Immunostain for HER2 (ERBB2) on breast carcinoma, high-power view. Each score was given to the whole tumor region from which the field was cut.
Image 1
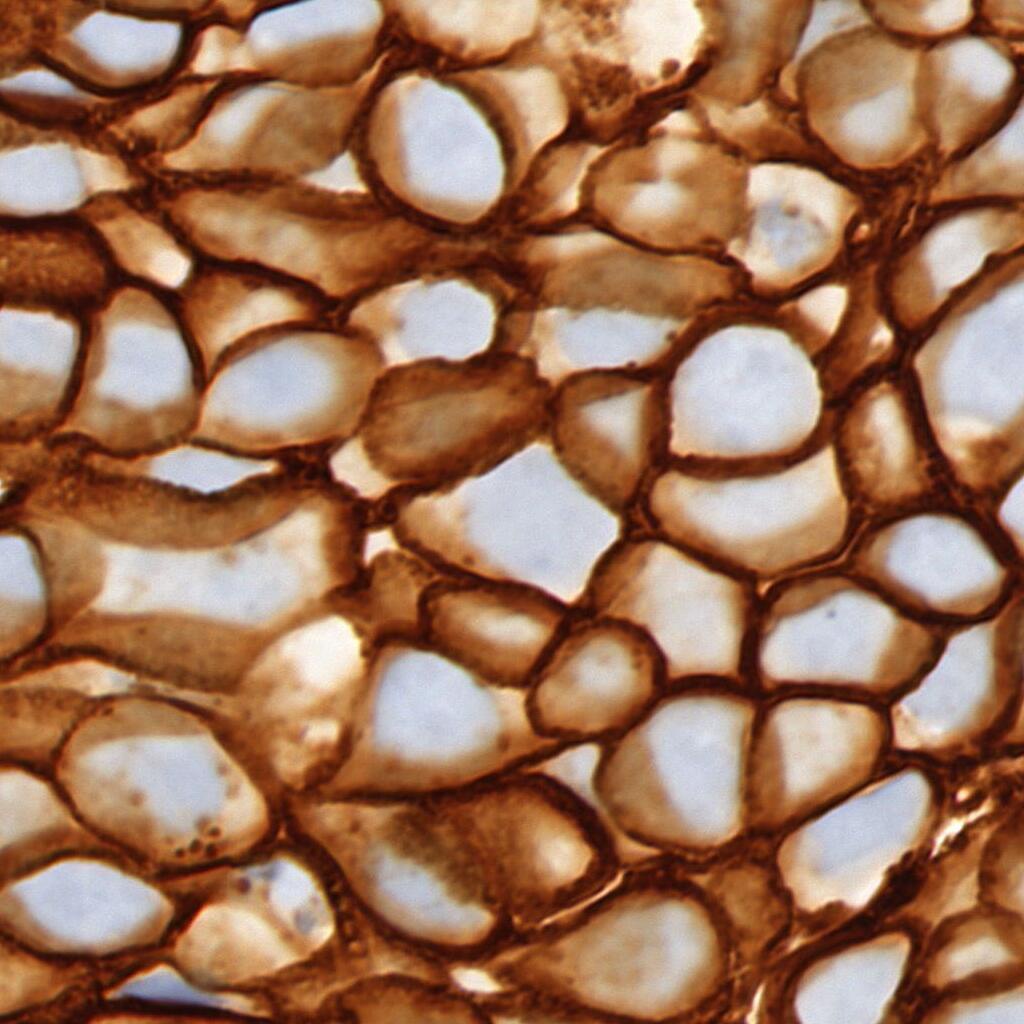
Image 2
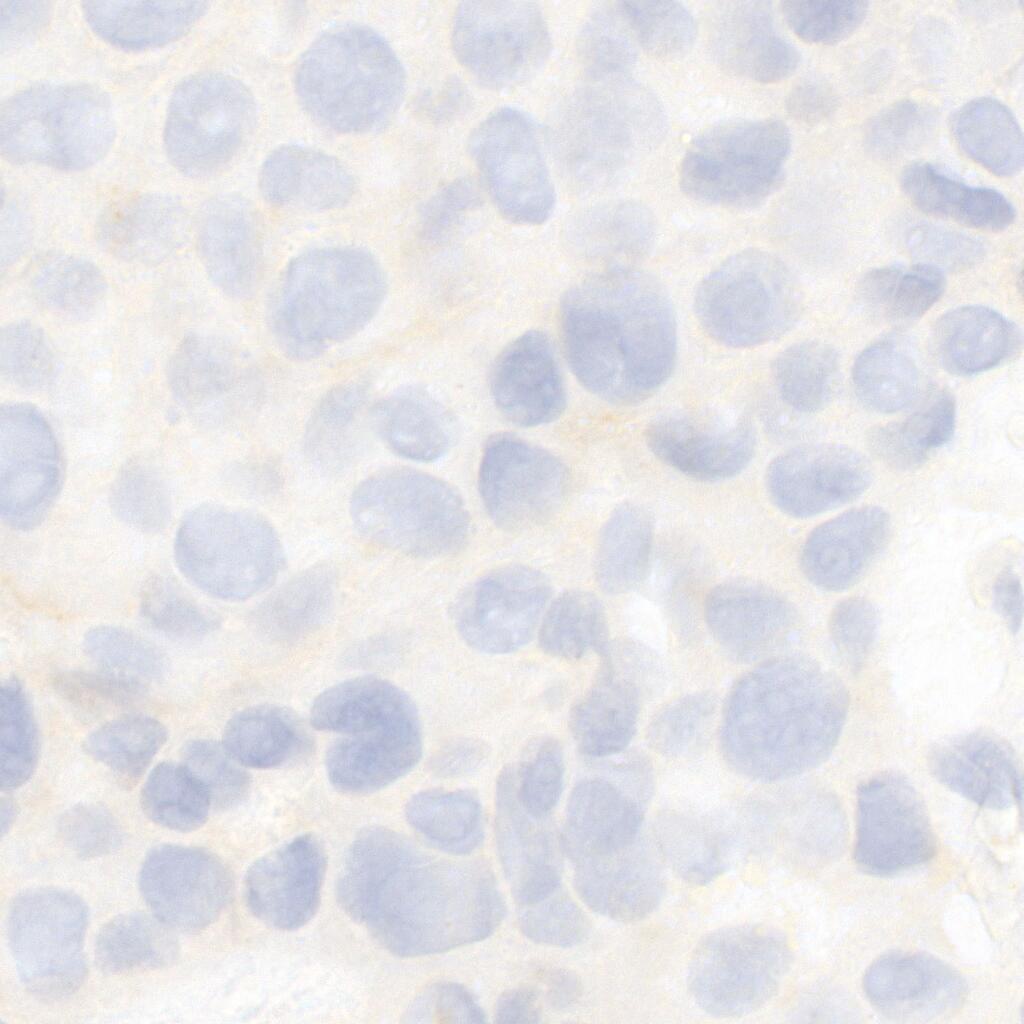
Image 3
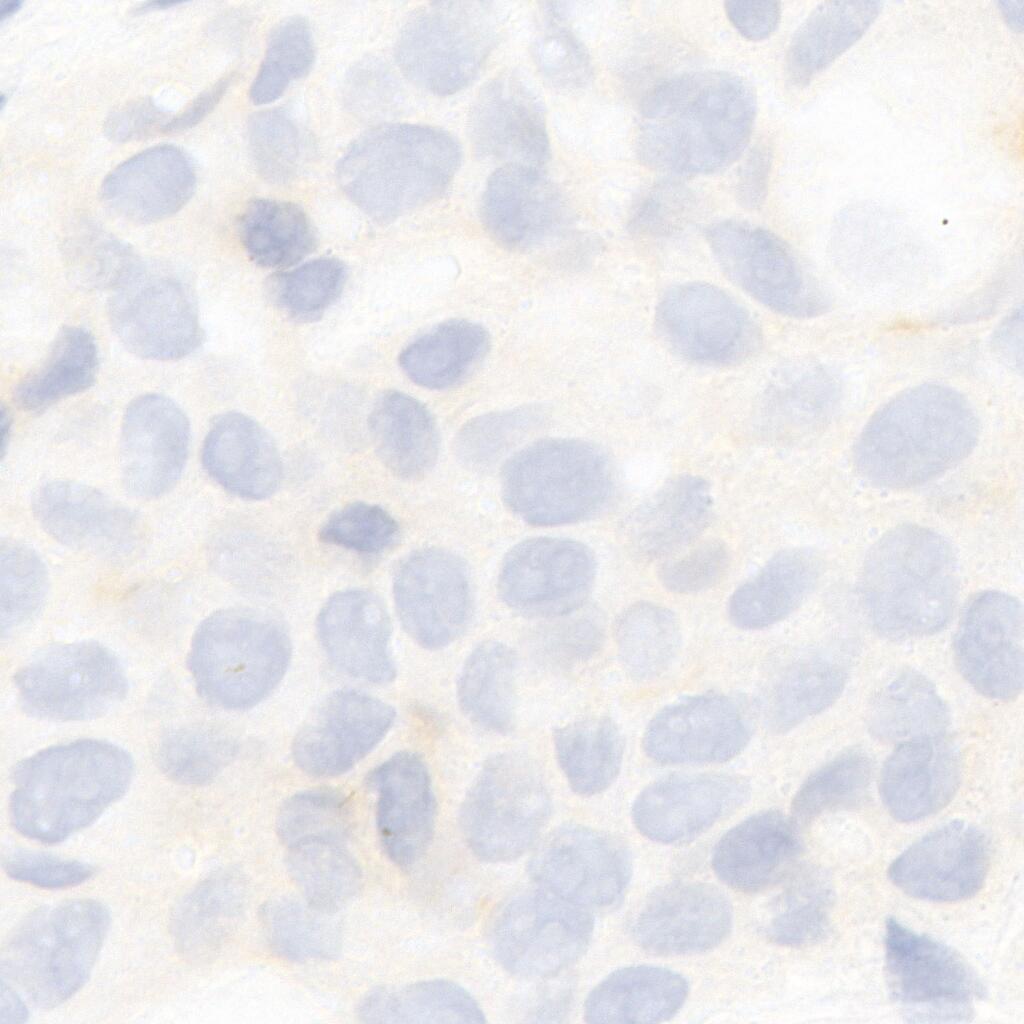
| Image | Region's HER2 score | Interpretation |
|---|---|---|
| 1 | 3+ | positive |
| 2 | 0 | negative |
| 3 | 0 | negative |